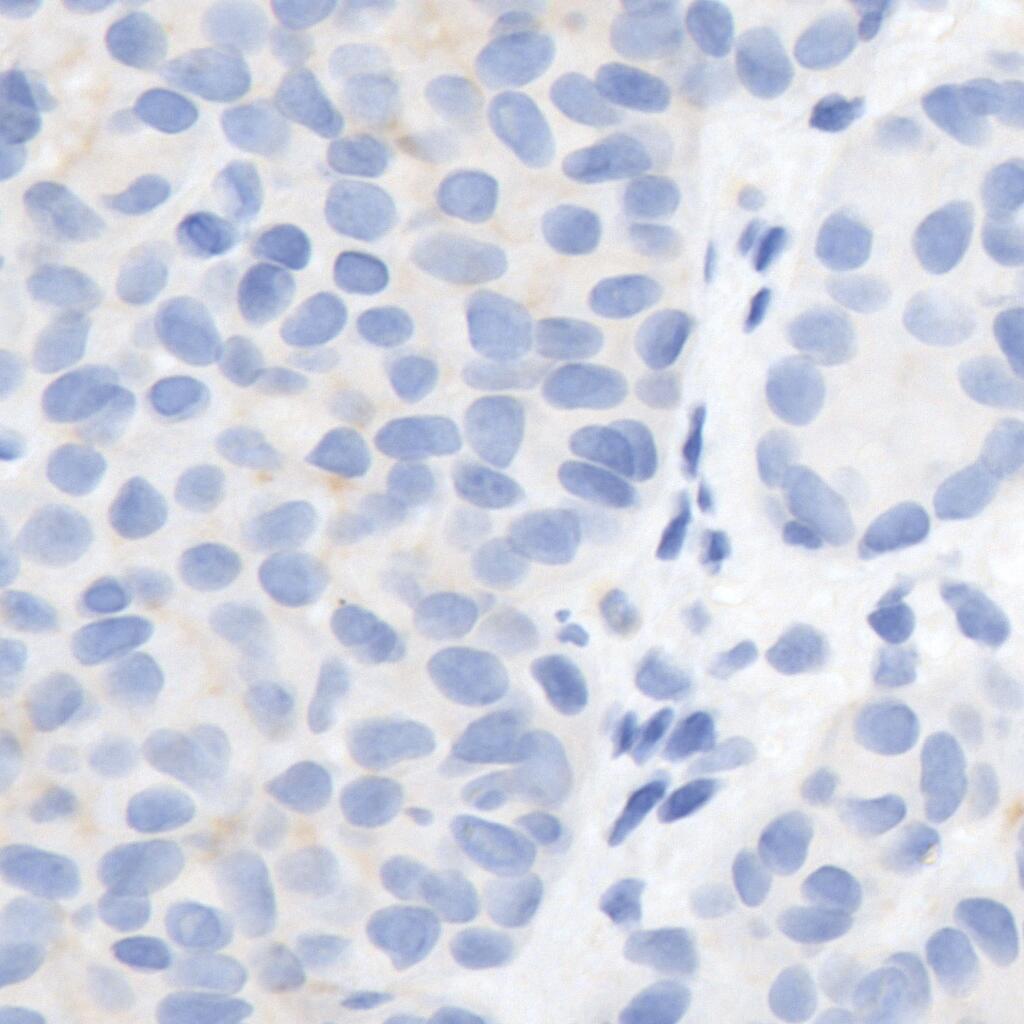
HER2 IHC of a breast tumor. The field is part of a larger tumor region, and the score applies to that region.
HER2 score of the region: 0 (negative).